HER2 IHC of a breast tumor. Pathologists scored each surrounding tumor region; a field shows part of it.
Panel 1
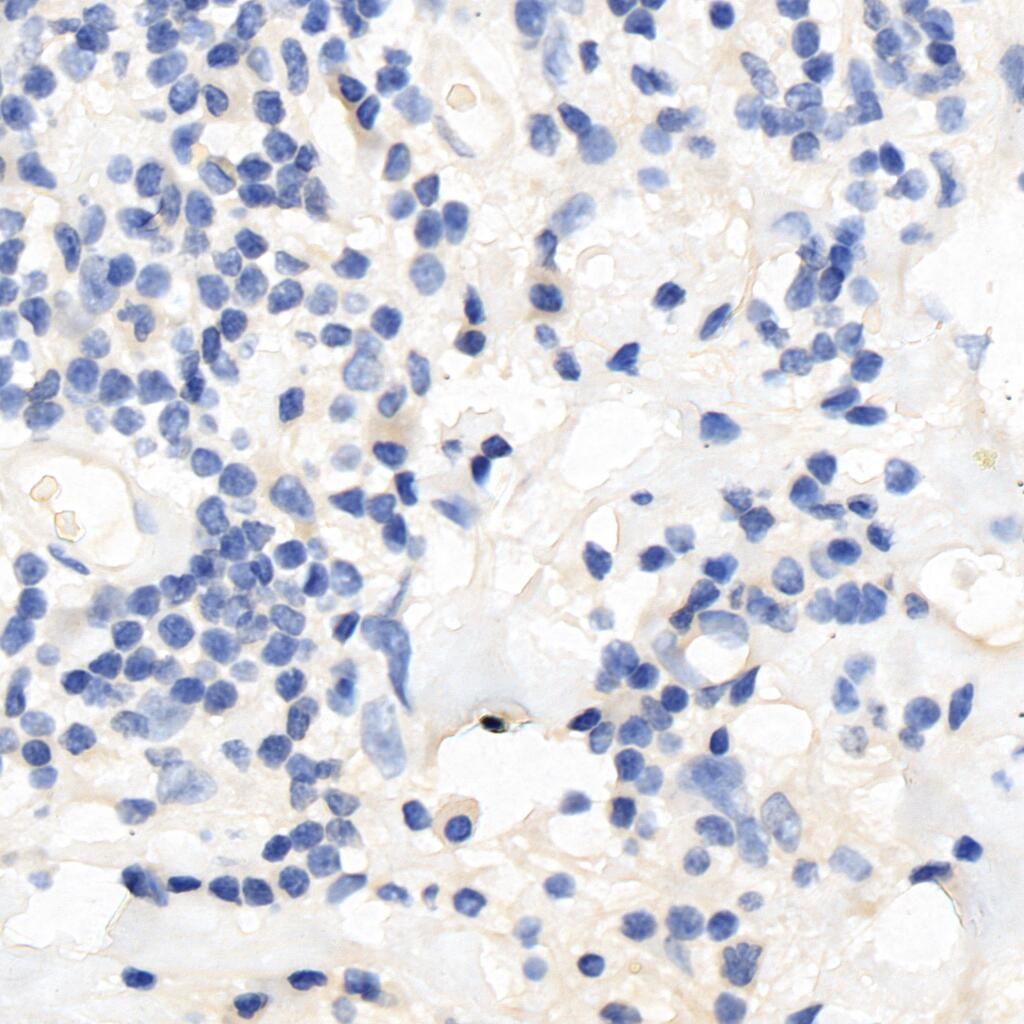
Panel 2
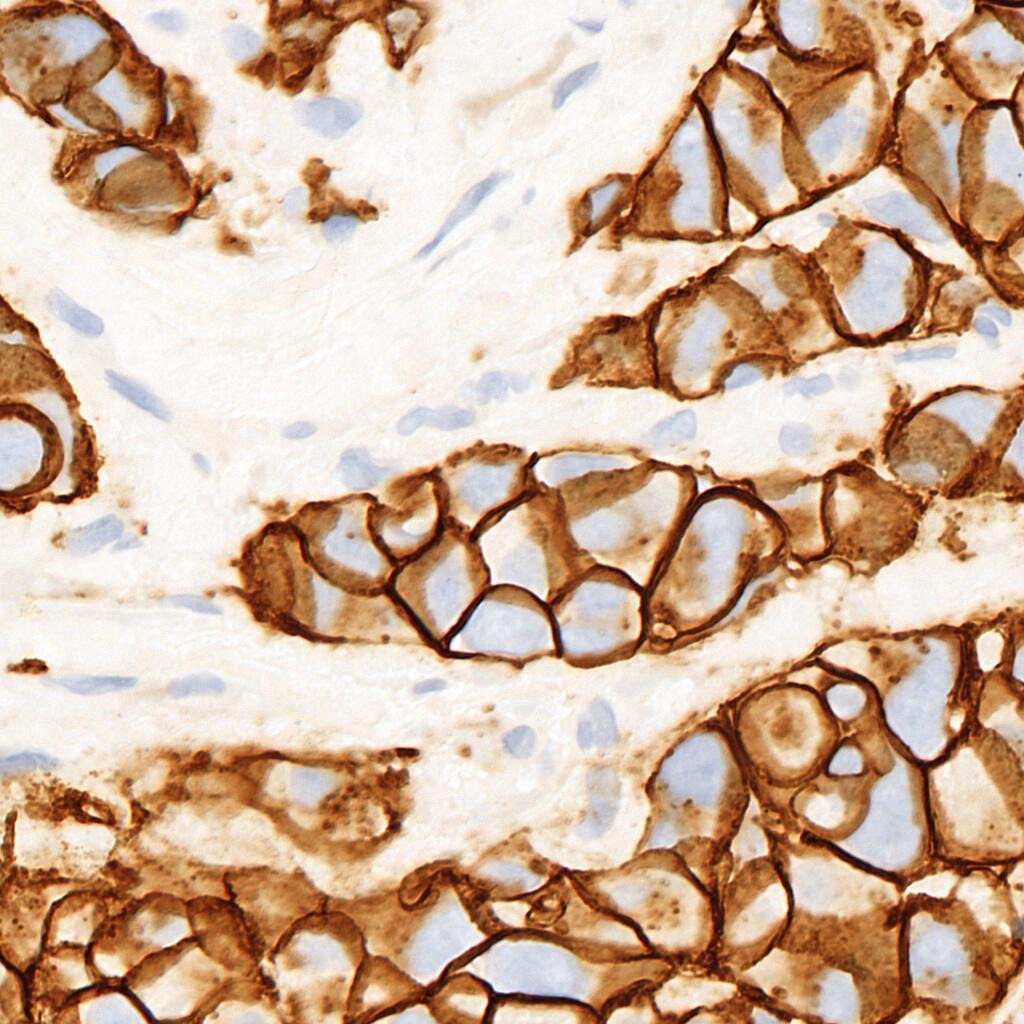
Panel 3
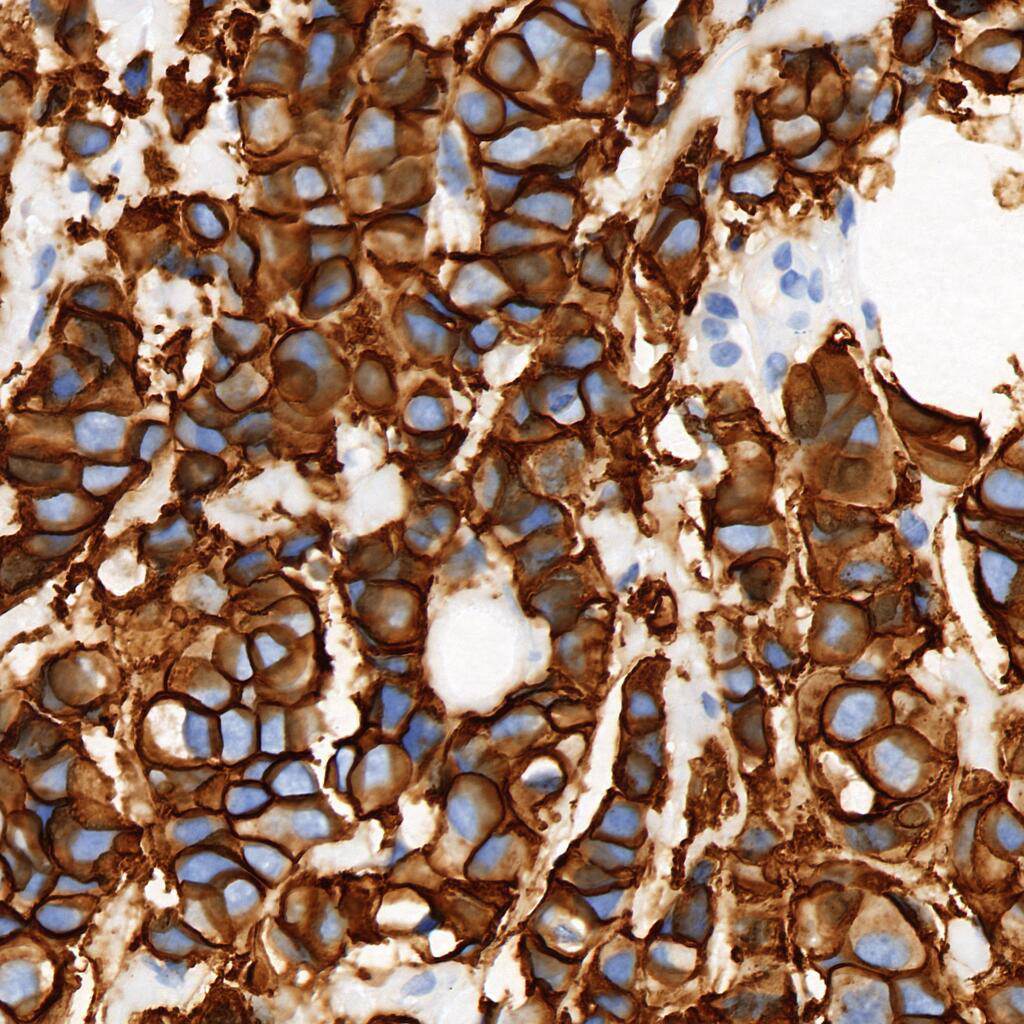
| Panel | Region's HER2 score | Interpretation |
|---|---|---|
| 1 | 0 | negative |
| 2 | 3+ | positive |
| 3 | 3+ | positive |